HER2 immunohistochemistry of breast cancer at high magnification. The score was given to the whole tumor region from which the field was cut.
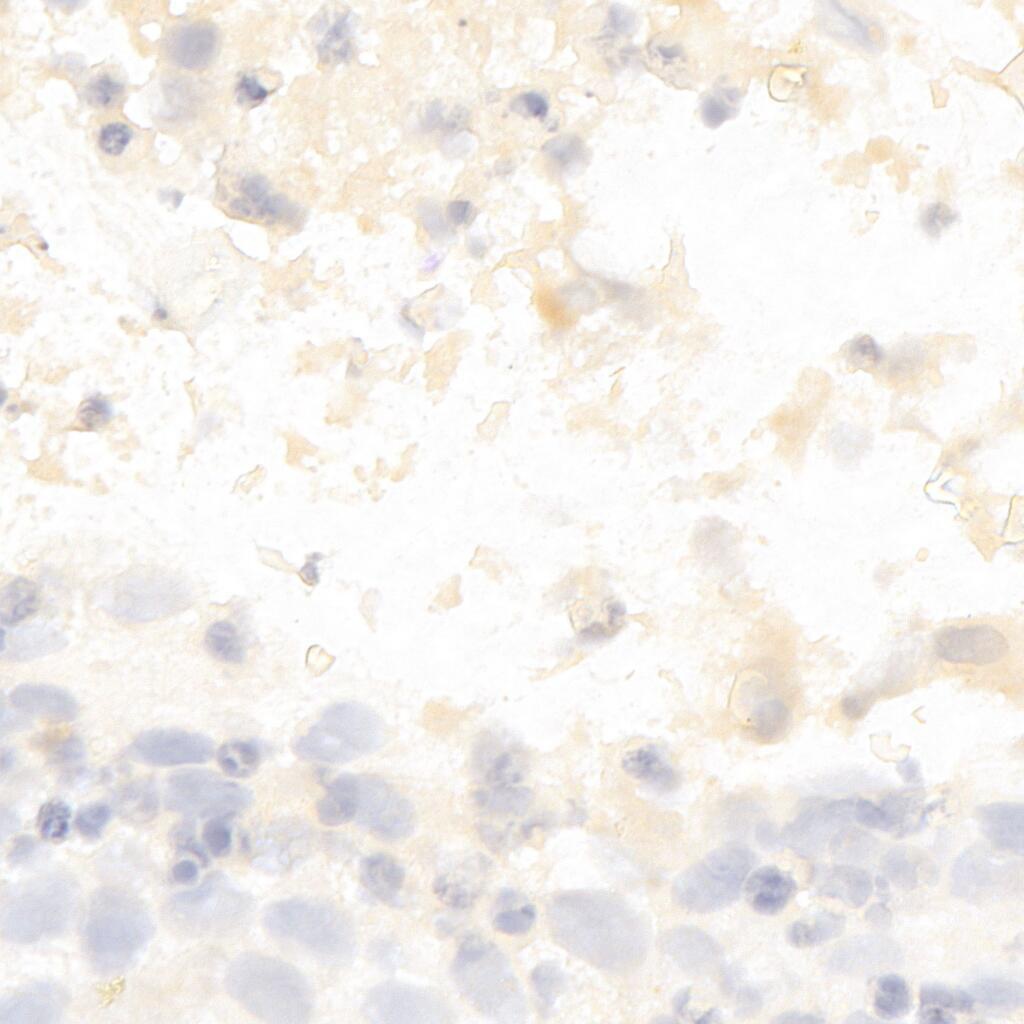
Region's HER2 IHC score: 0
Interpretation: negative